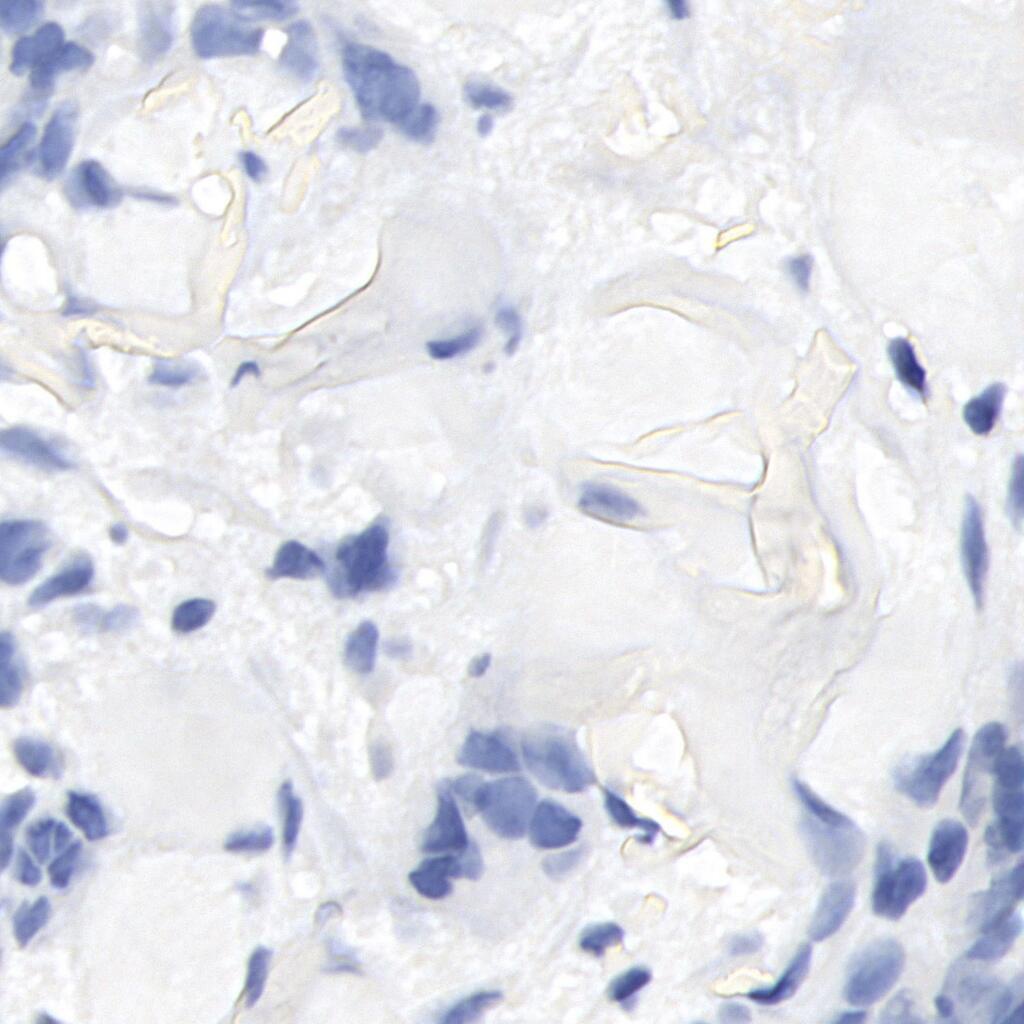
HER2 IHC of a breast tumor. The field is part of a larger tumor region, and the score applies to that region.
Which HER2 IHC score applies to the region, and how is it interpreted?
The region scores 0, which is negative. One field does not decide a patient's score, which is read over all tumor cells in the specimen.